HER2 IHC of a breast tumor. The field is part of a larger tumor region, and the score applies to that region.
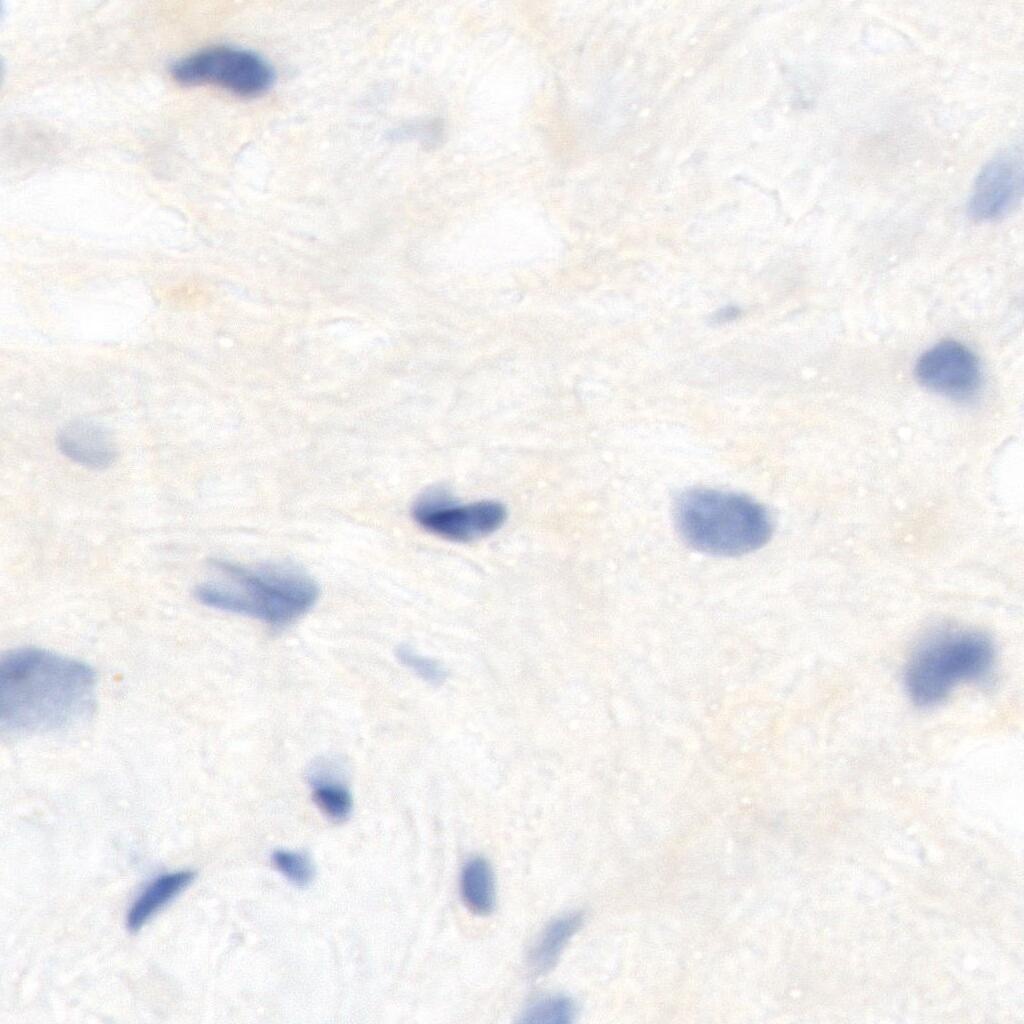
The region scores 0, which is negative. A patient's HER2 score is read over the whole tumor, not one field.